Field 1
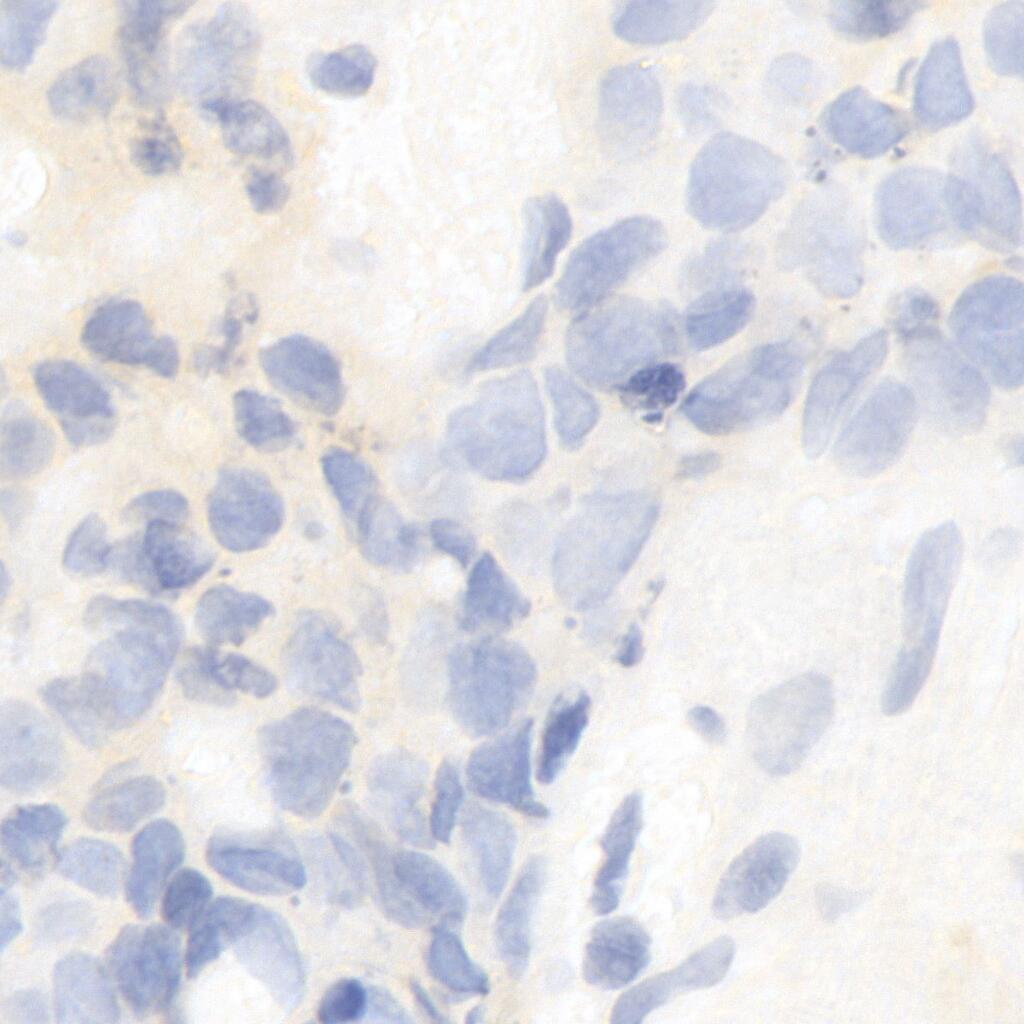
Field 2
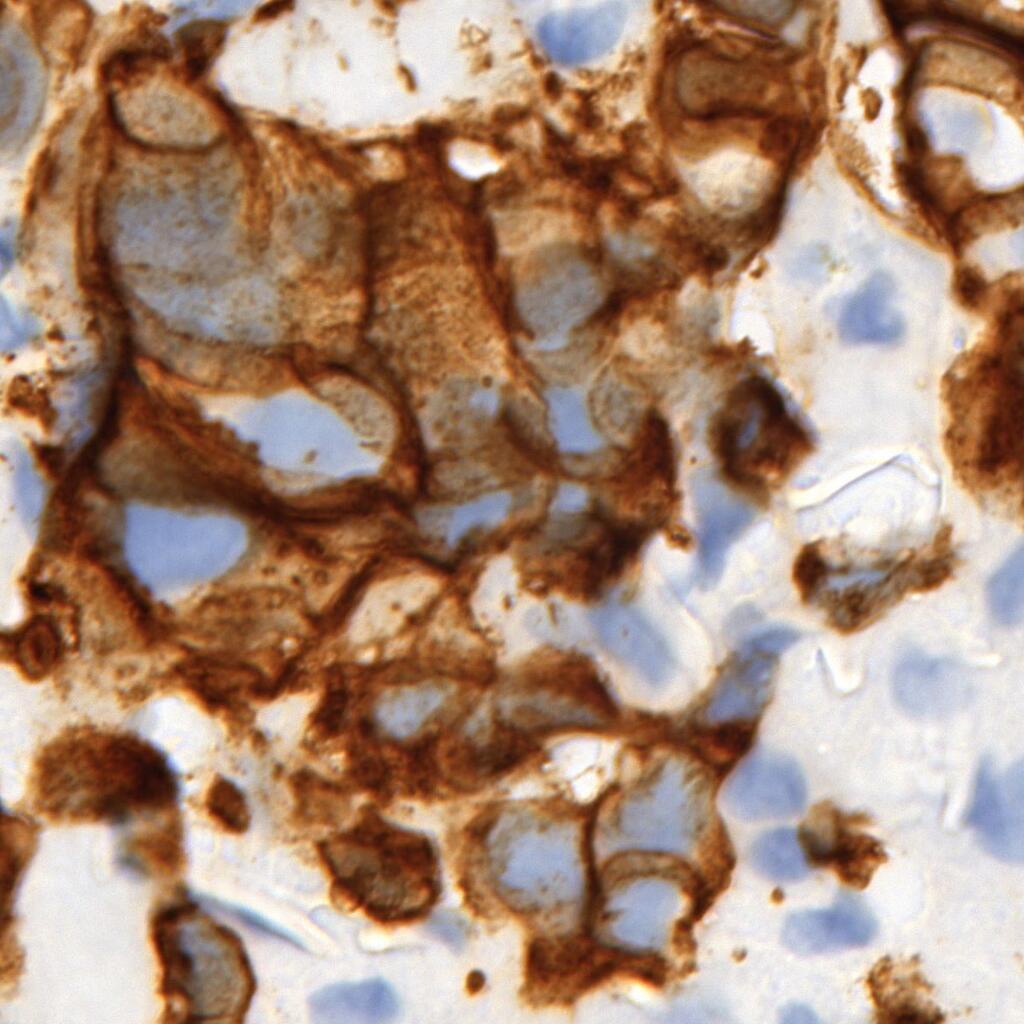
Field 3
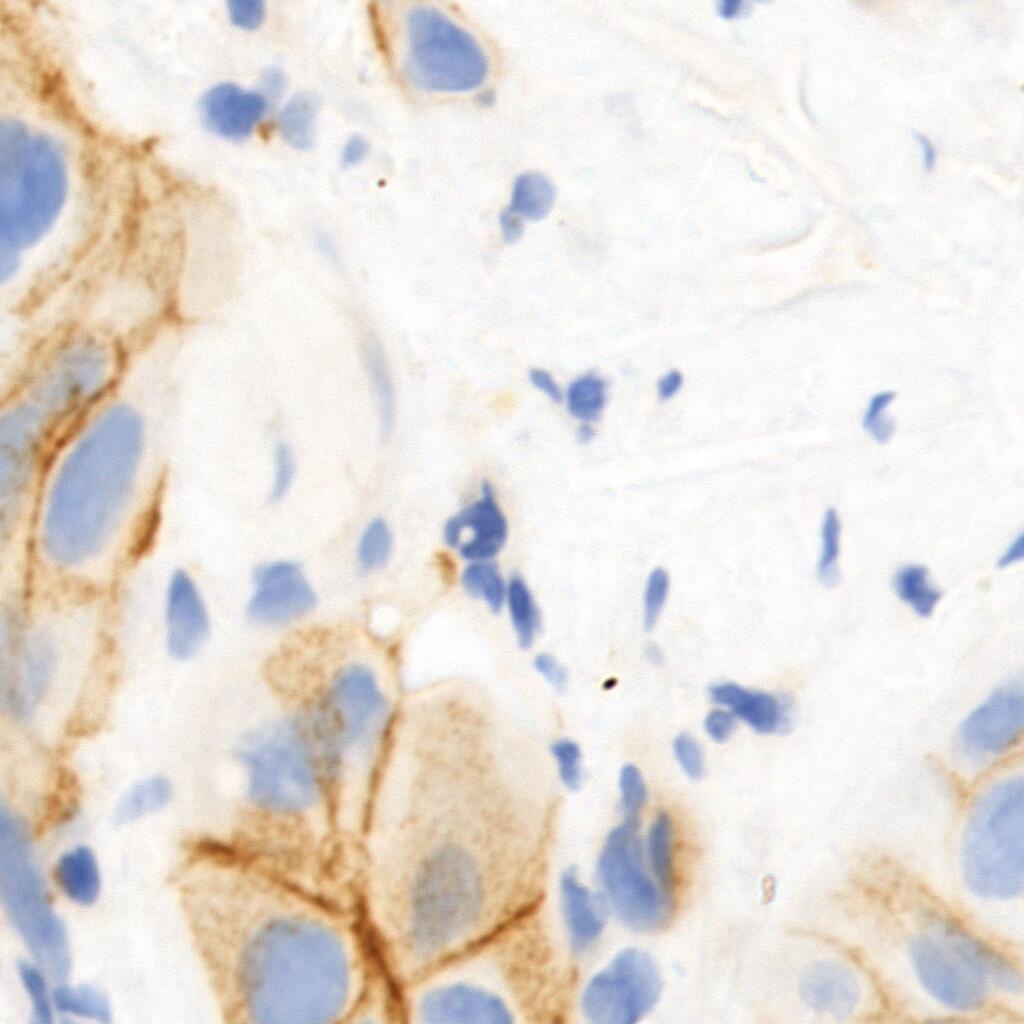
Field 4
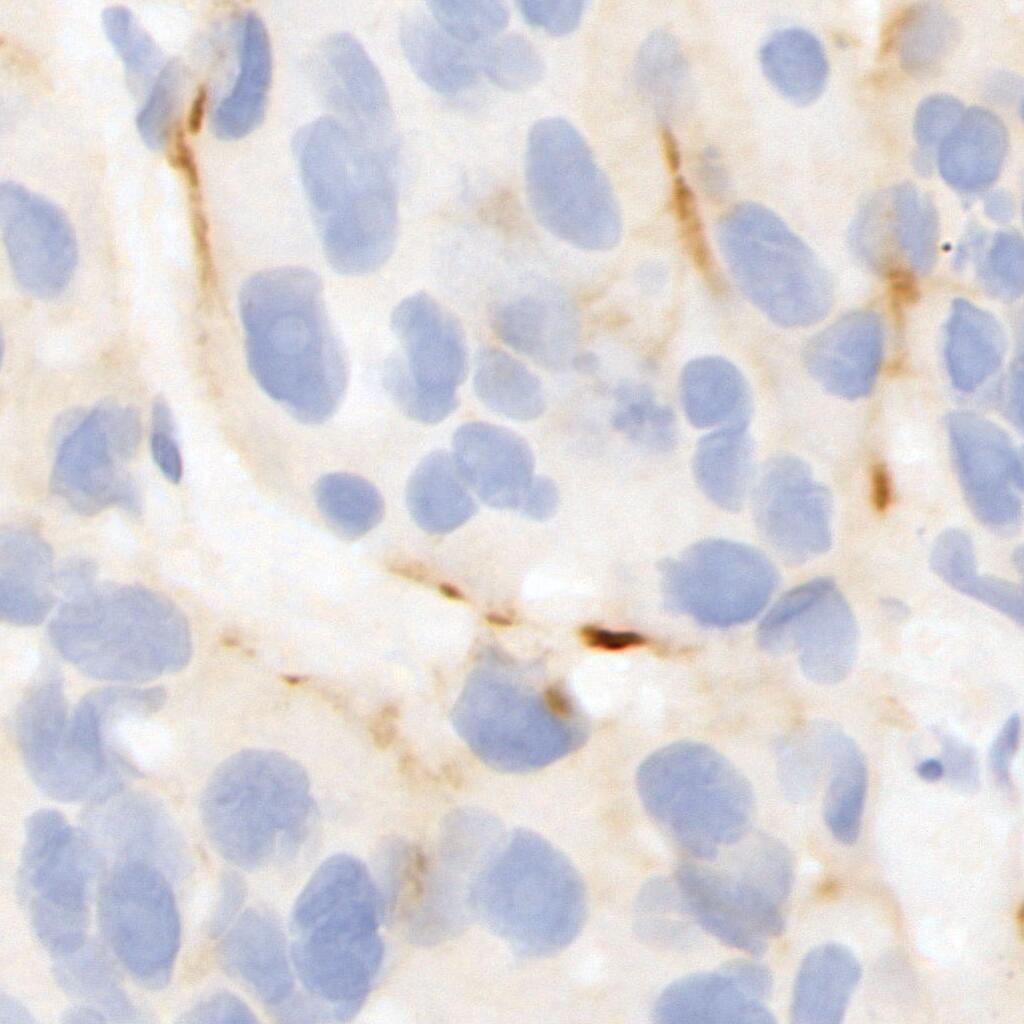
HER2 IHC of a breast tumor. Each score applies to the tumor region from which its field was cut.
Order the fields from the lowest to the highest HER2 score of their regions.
Field 1 (0), Field 4 (1+), Field 3 (2+), Field 2 (3+).
Field 1: negative.
Field 2: positive.
Field 3: equivocal.
Field 4: negative.